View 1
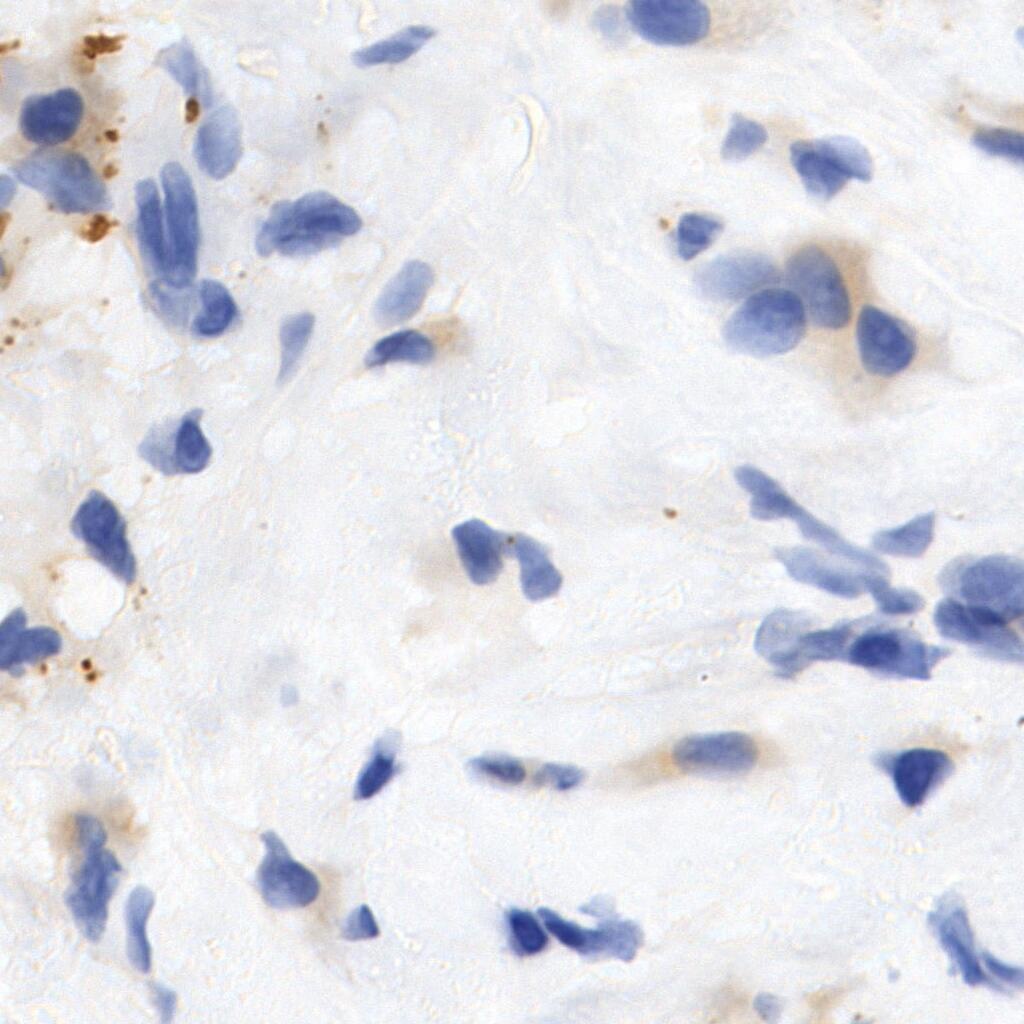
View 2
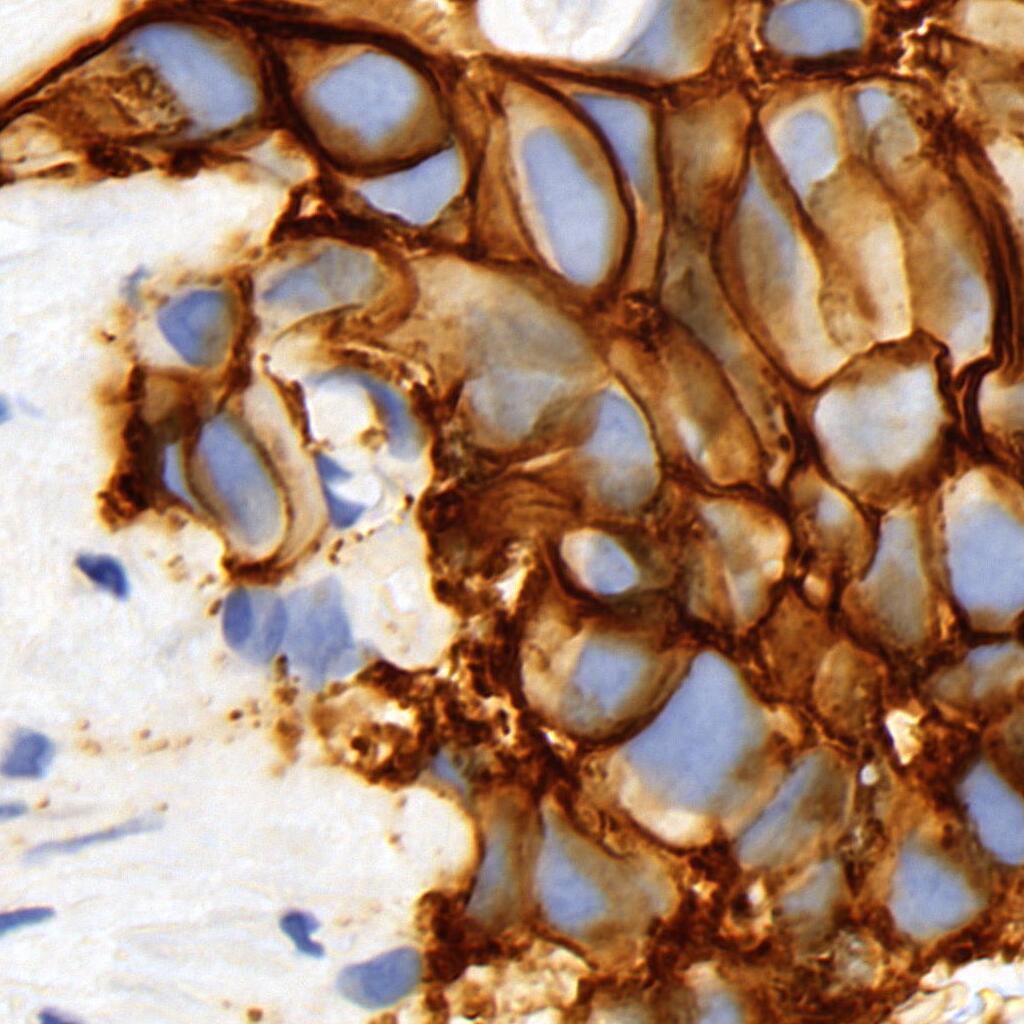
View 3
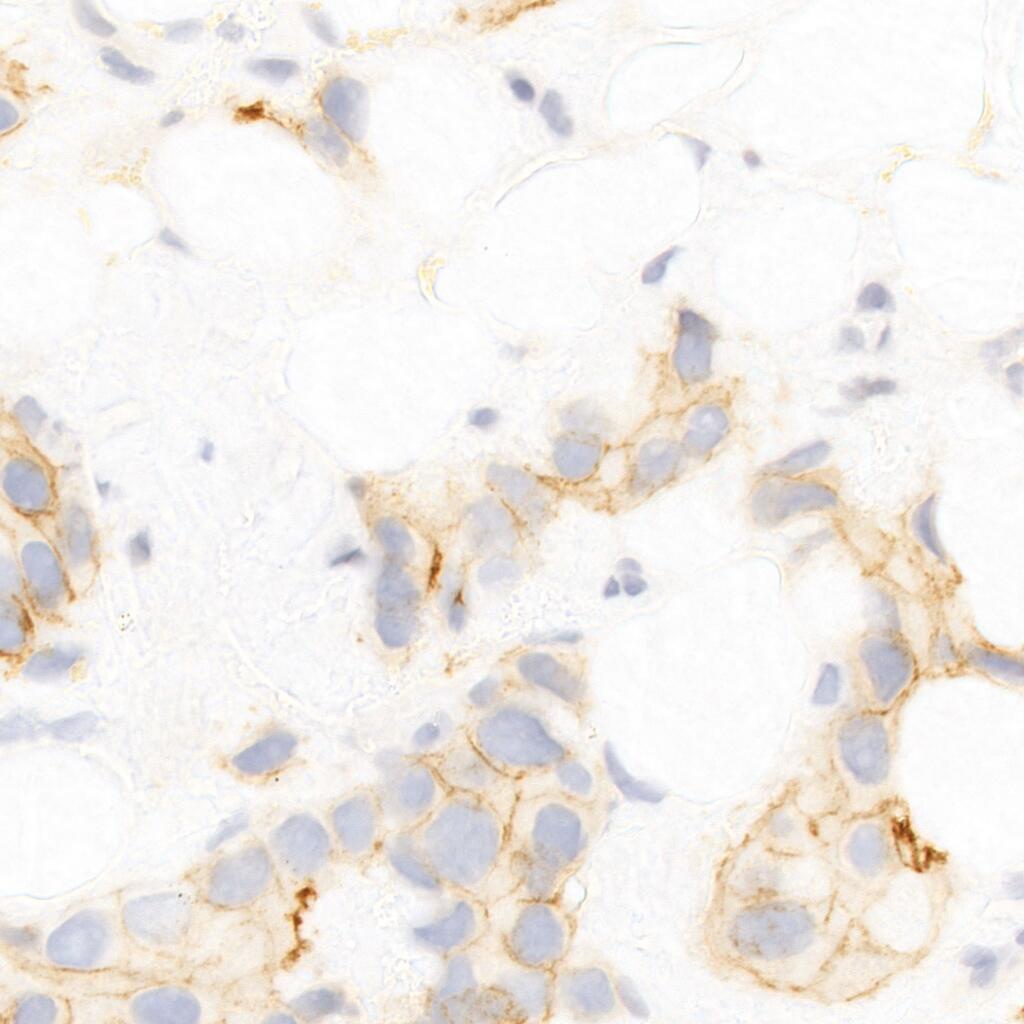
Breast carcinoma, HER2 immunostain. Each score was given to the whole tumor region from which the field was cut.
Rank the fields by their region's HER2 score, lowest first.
View 1 (0), View 3 (1+), View 2 (3+).
View 1: negative.
View 2: positive.
View 3: negative.